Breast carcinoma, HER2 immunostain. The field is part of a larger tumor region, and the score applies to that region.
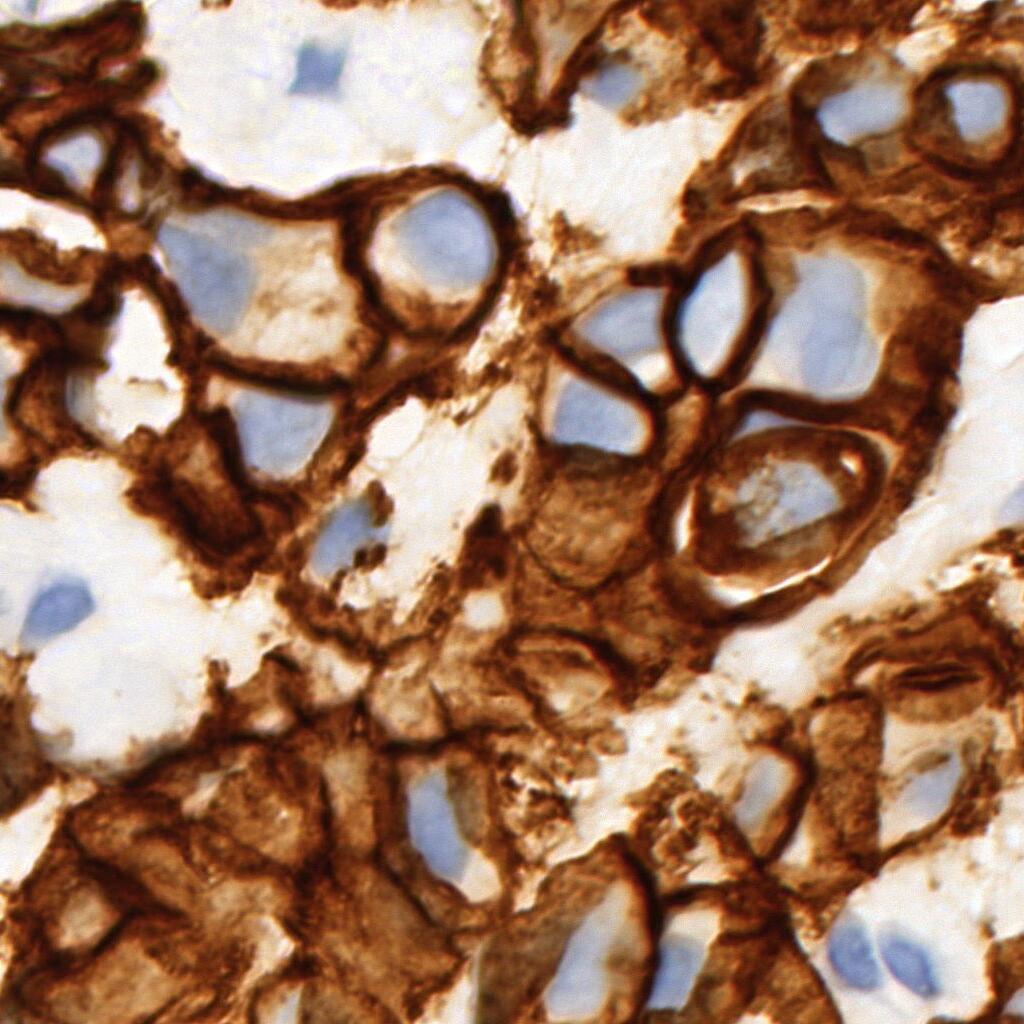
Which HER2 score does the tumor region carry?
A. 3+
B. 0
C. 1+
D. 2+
A. 3+